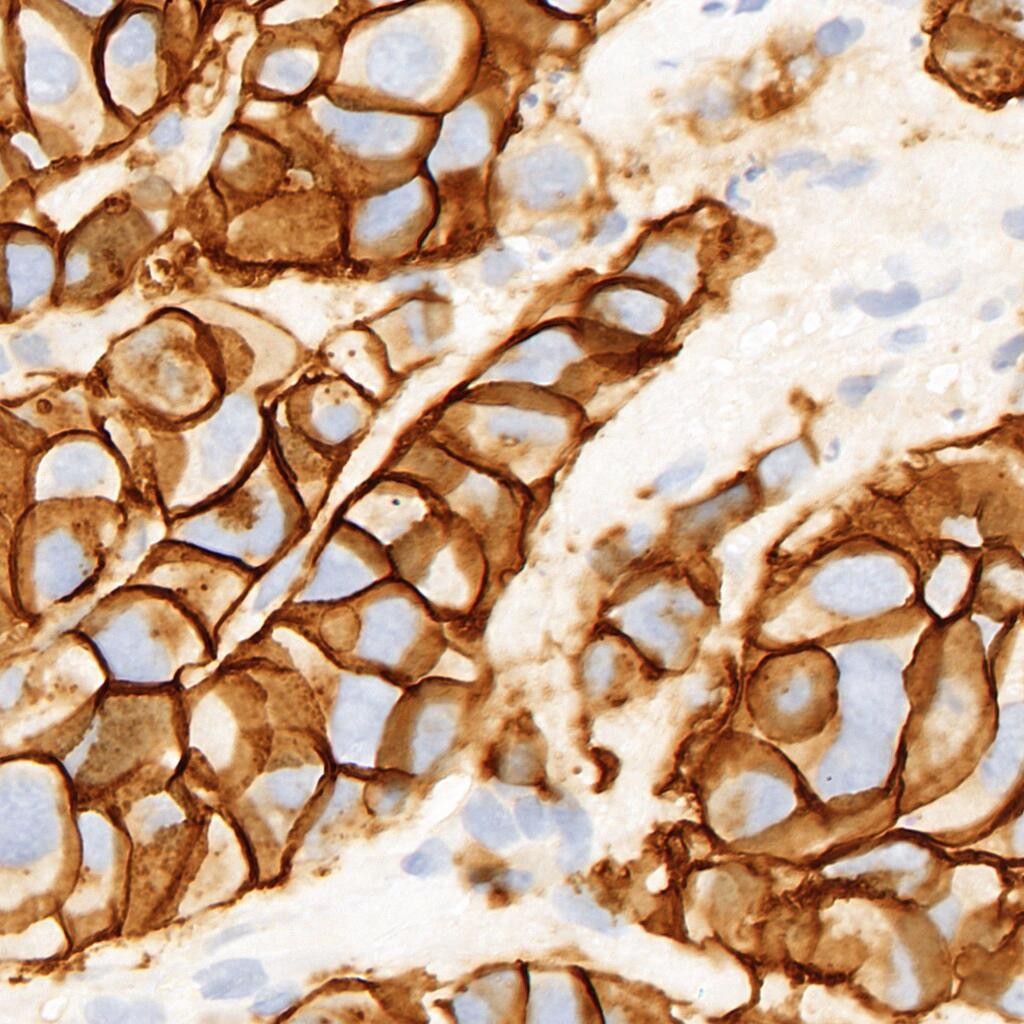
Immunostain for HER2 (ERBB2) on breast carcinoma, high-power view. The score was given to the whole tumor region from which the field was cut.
IHC score of the tumor region: 3+
Interpretation: positive